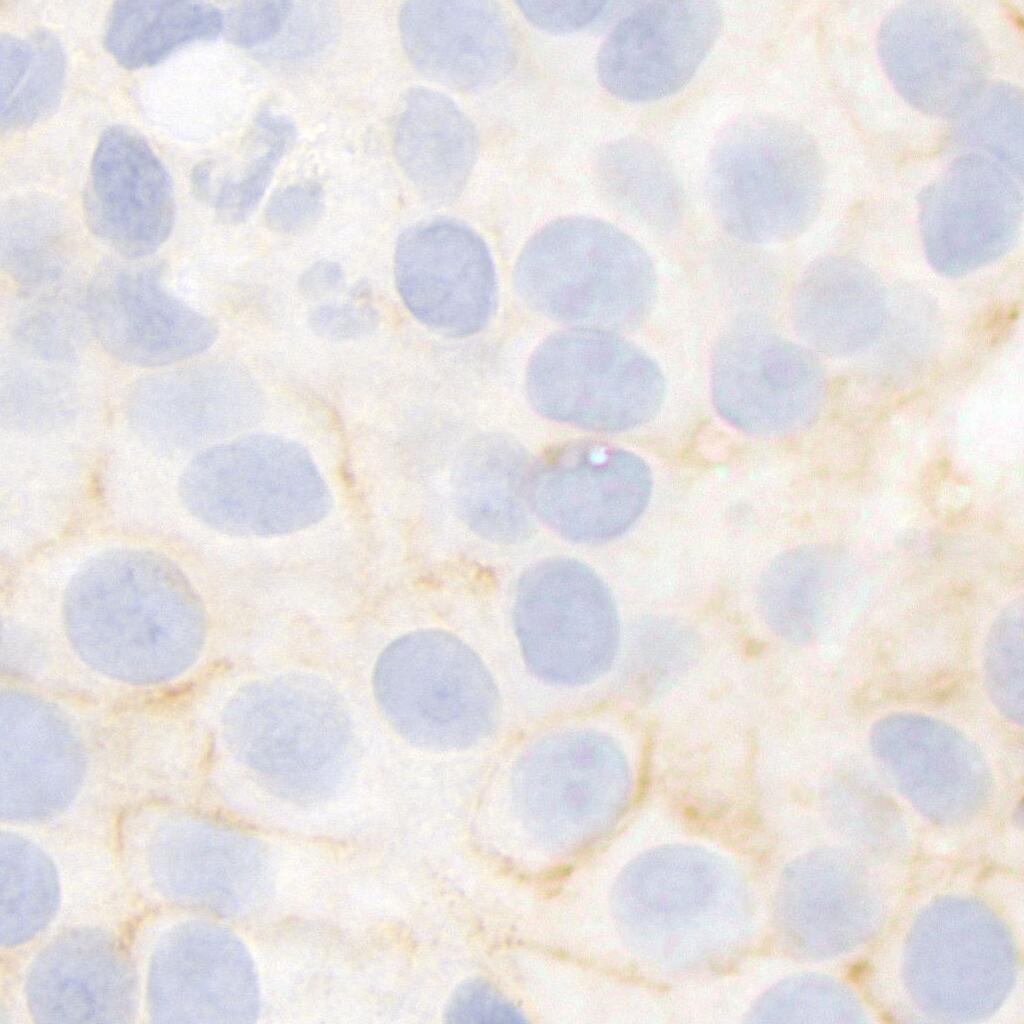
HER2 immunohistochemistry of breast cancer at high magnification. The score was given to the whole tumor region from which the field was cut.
IHC score of the tumor region: 1+, negative.